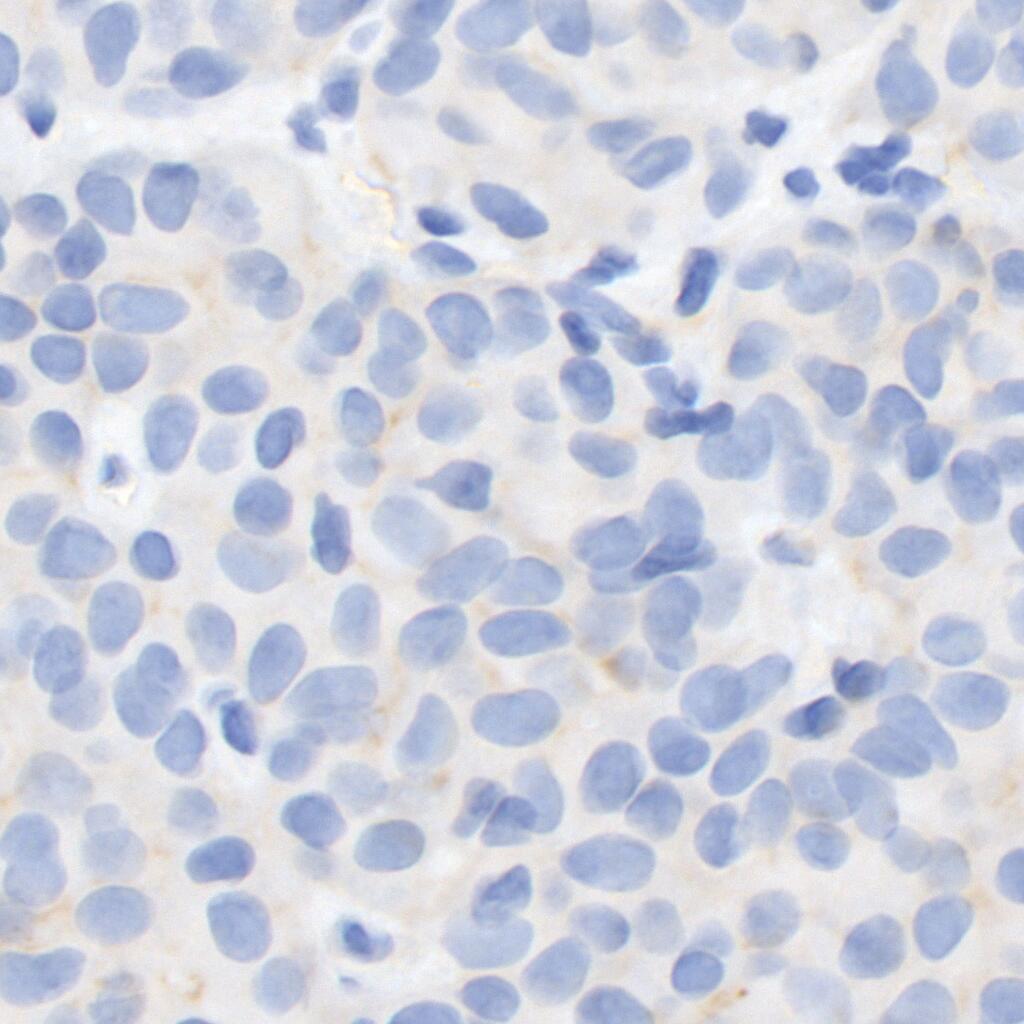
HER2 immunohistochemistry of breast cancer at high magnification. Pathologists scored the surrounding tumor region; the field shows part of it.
HER2 score of the region: 0
Interpretation: negative